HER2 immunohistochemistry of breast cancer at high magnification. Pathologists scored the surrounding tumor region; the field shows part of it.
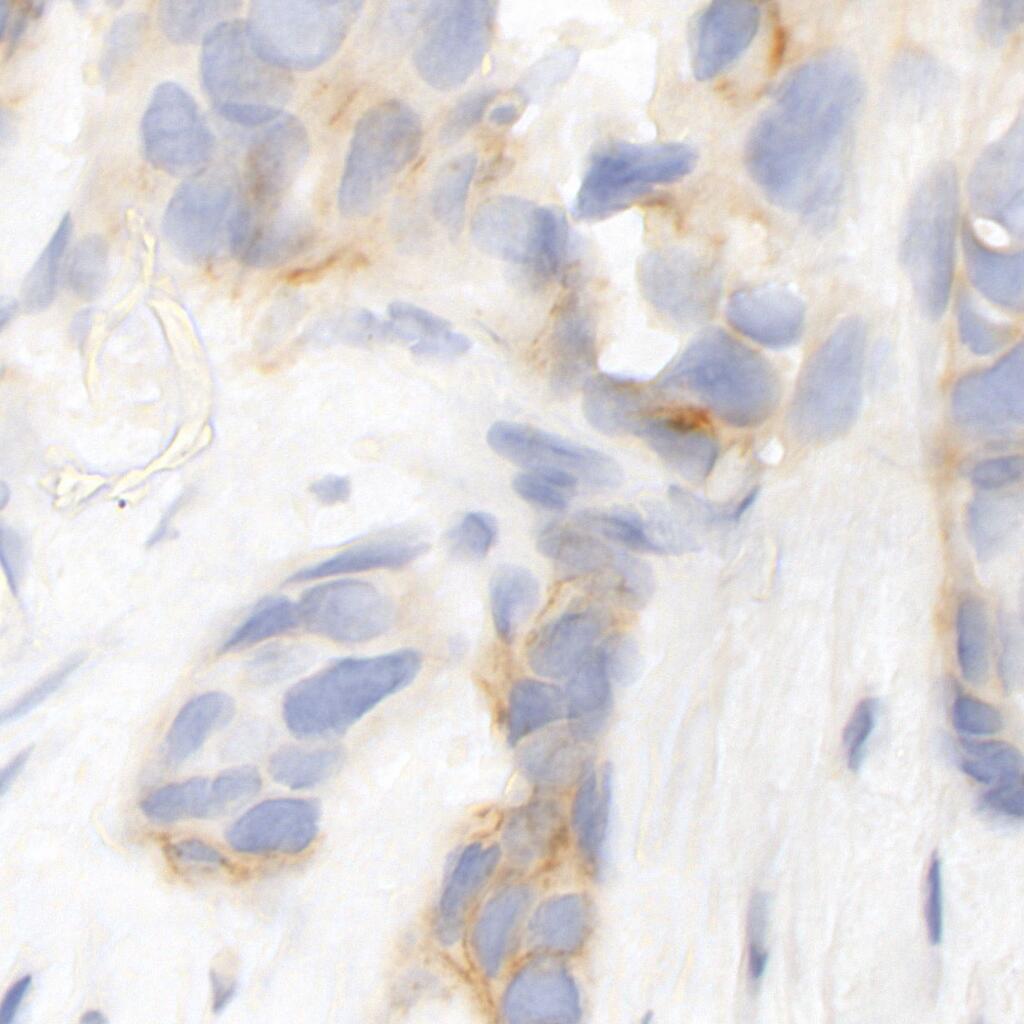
The region scores 1+, which is negative.